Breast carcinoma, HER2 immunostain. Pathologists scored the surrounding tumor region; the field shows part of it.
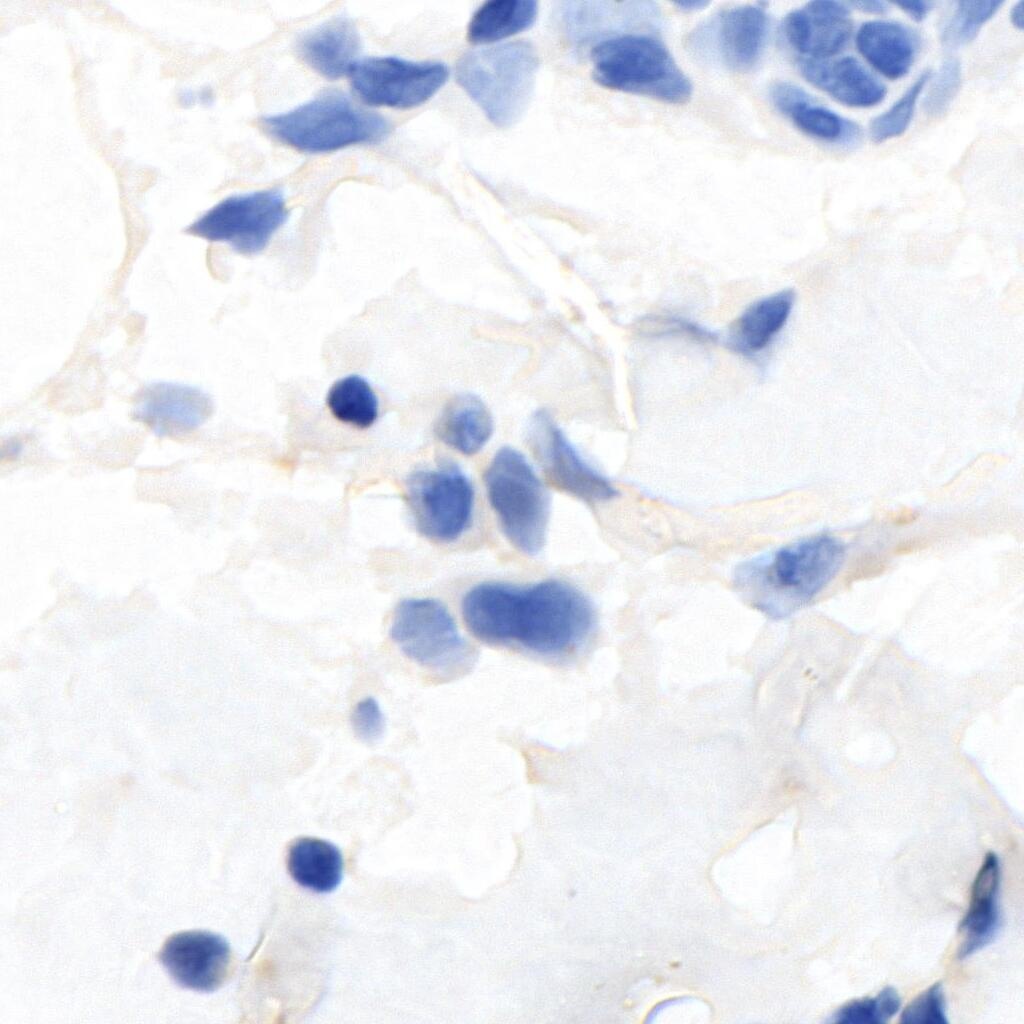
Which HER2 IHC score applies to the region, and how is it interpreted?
IHC score of the tumor region: 0, negative.